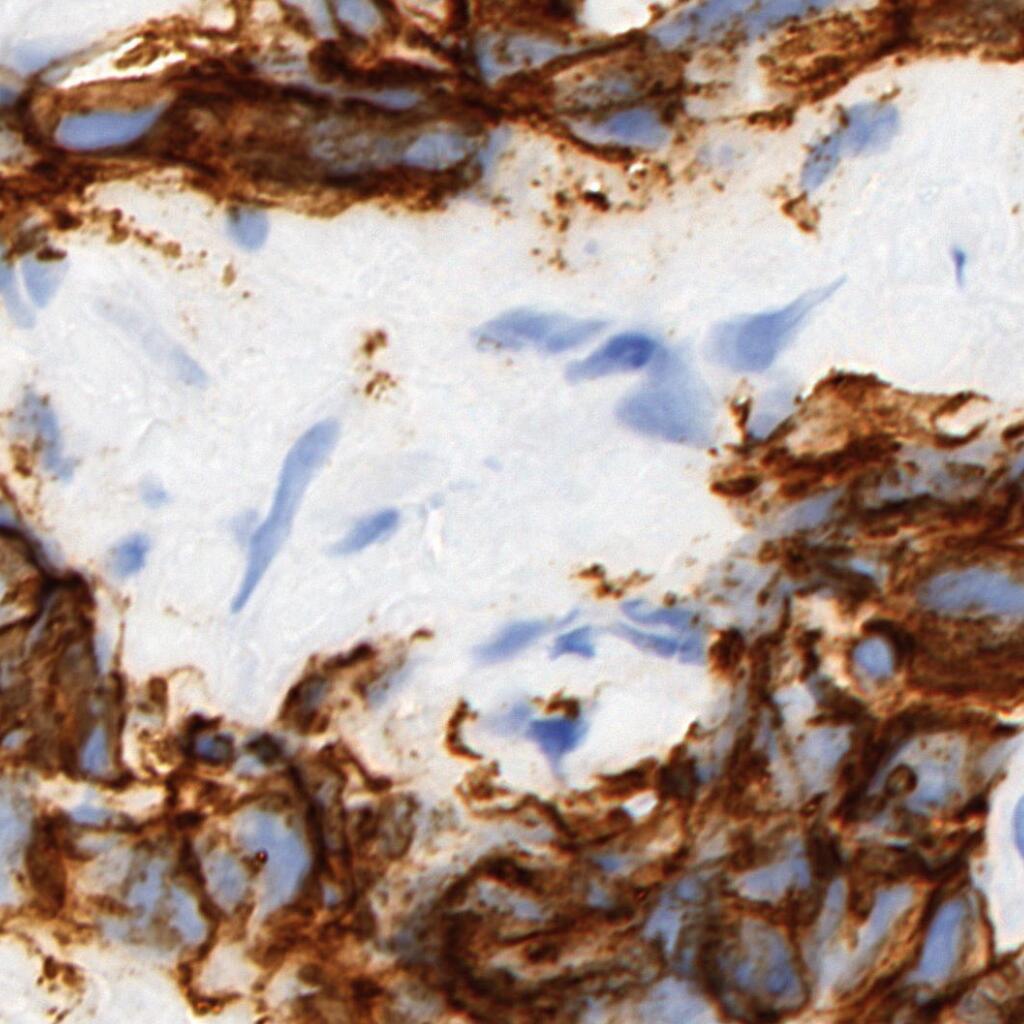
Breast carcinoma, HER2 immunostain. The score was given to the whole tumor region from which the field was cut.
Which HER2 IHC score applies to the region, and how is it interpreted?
Region's HER2 IHC score: 3+ (positive).